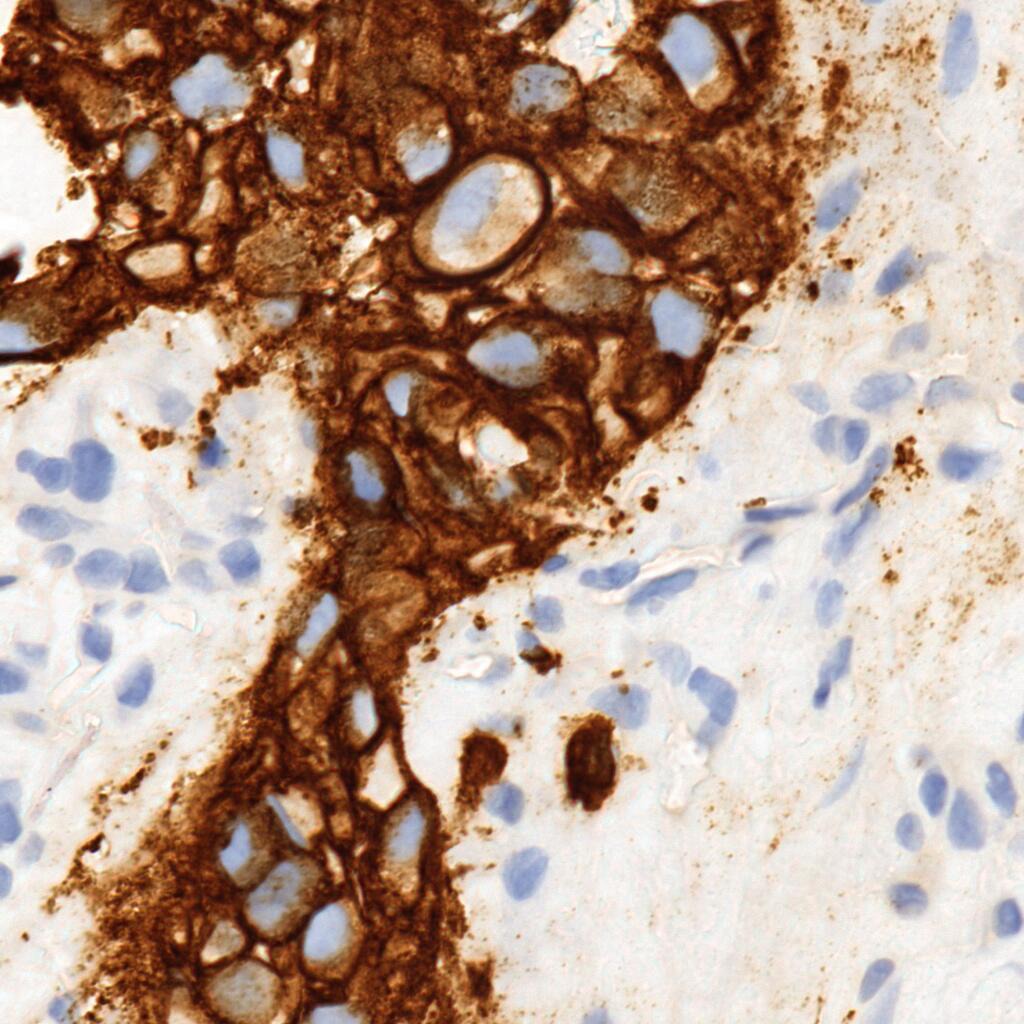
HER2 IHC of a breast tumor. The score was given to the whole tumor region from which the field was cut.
IHC score of the tumor region: 3+
Interpretation: positive